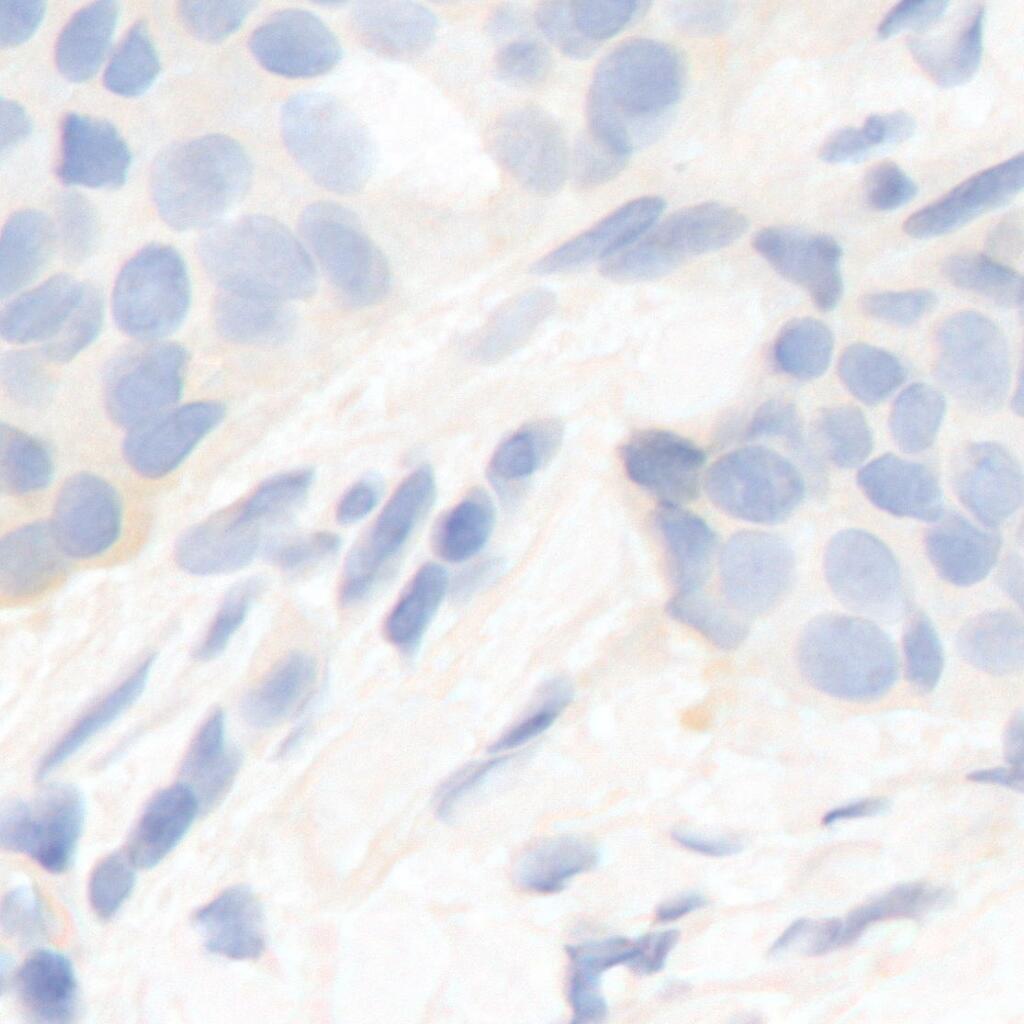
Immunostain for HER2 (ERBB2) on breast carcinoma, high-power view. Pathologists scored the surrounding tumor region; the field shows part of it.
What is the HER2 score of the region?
The region scores 0, which is negative.